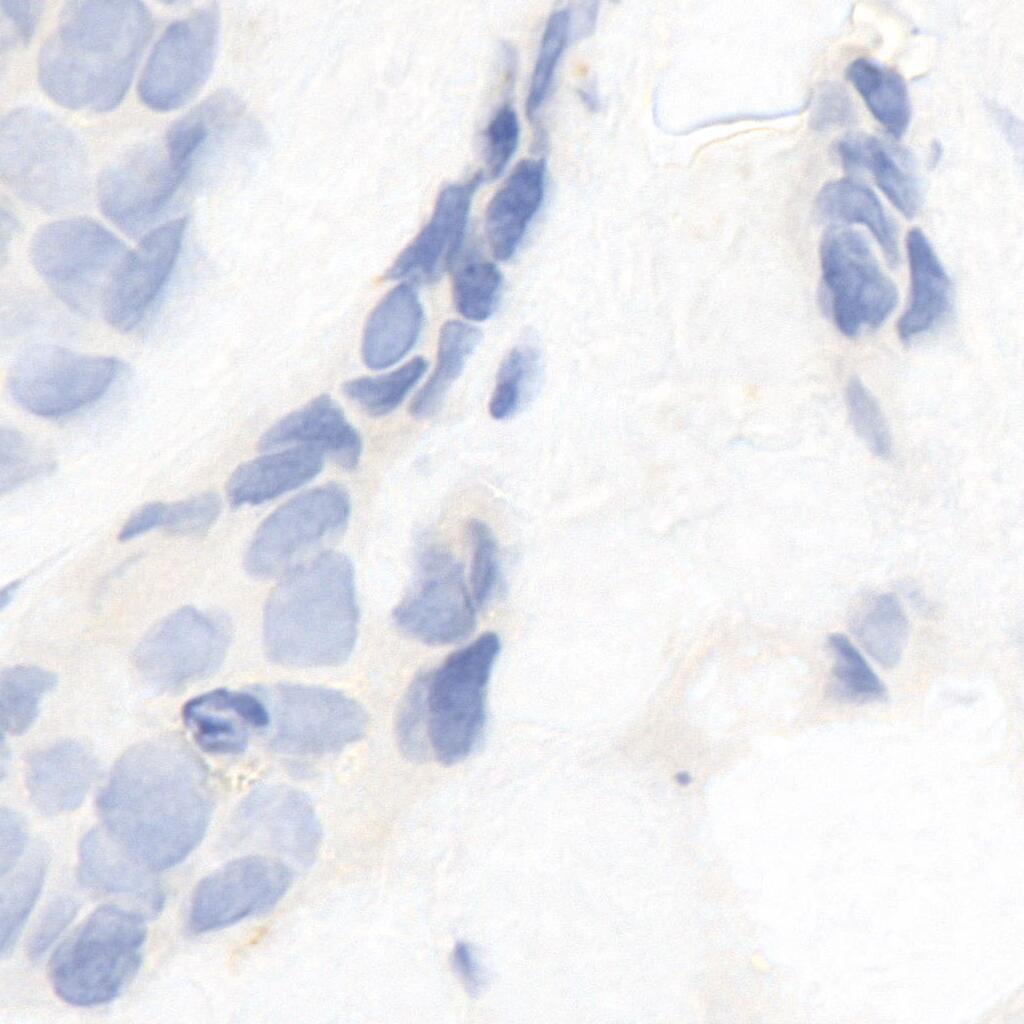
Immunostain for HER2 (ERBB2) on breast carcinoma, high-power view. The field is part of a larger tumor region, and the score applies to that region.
Region's HER2 IHC score: 0, negative.